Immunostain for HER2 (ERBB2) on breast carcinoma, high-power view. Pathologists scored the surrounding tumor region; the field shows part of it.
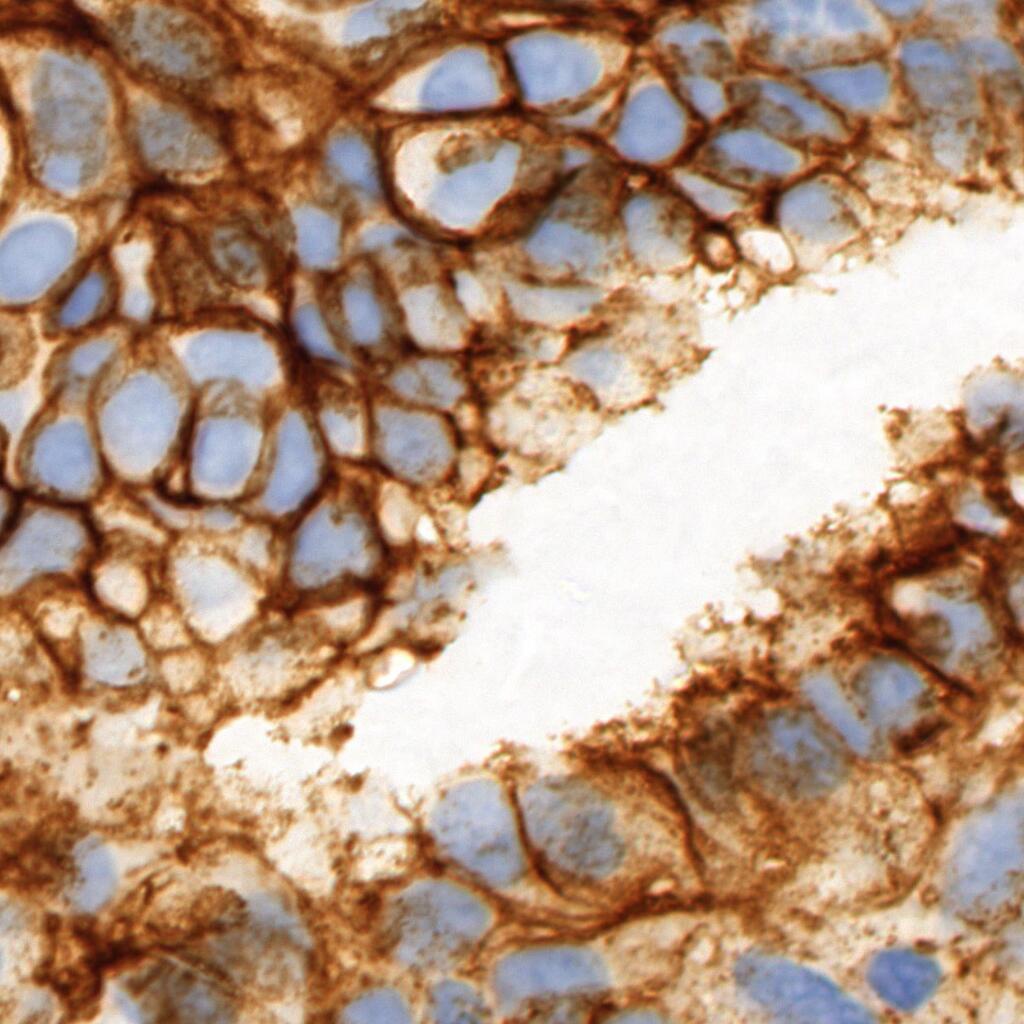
Region's HER2 IHC score: 3+
Interpretation: positive